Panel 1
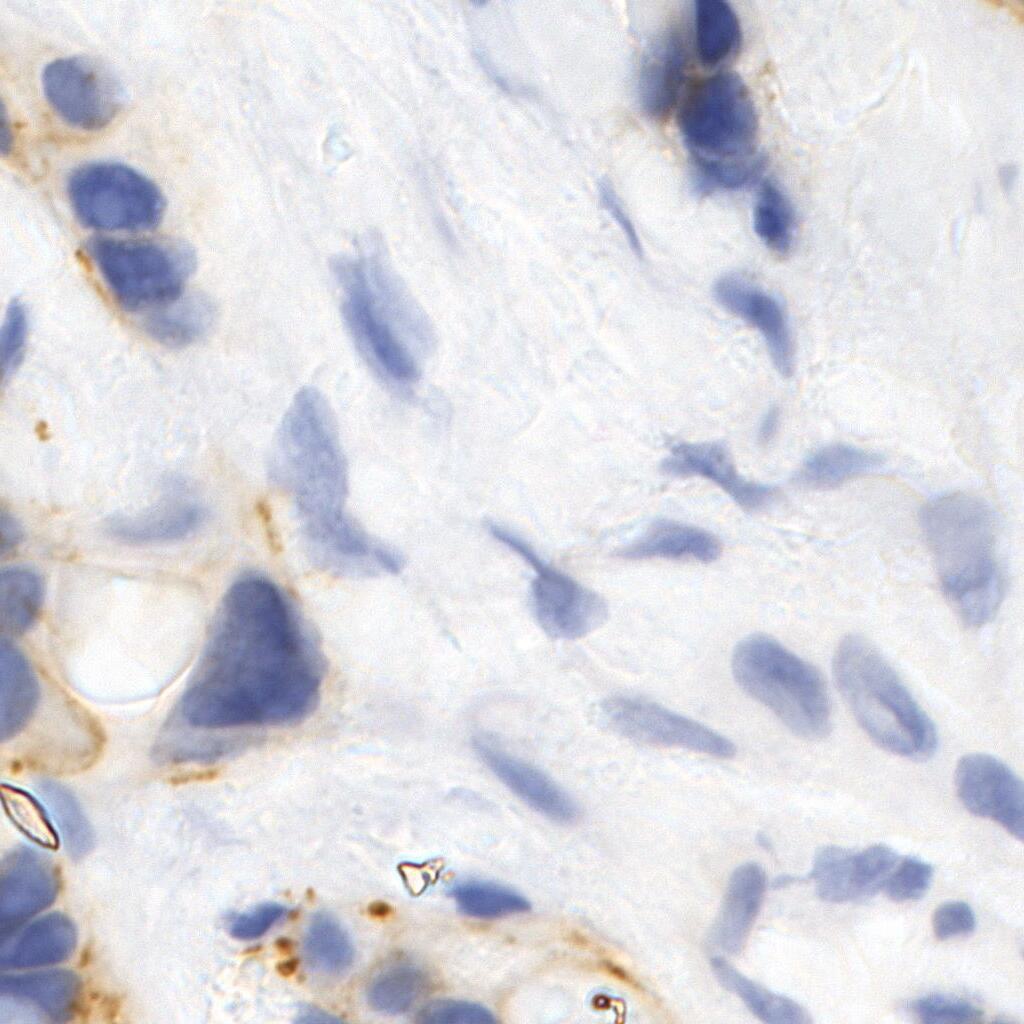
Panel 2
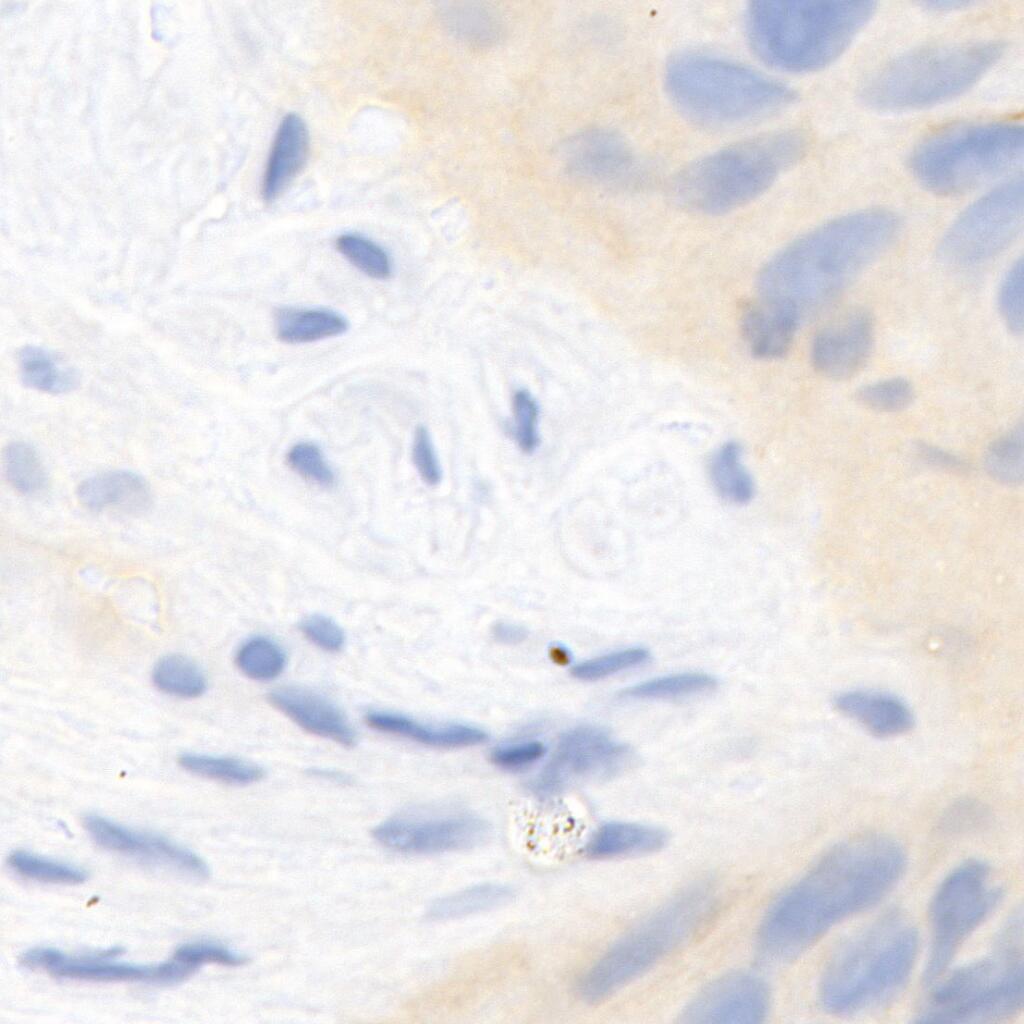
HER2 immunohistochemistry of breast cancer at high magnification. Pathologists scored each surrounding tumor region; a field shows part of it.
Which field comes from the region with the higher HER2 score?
The region of Panel 1 (1+) scores higher than the region of Panel 2 (0).
Panel 1: negative.
Panel 2: negative.